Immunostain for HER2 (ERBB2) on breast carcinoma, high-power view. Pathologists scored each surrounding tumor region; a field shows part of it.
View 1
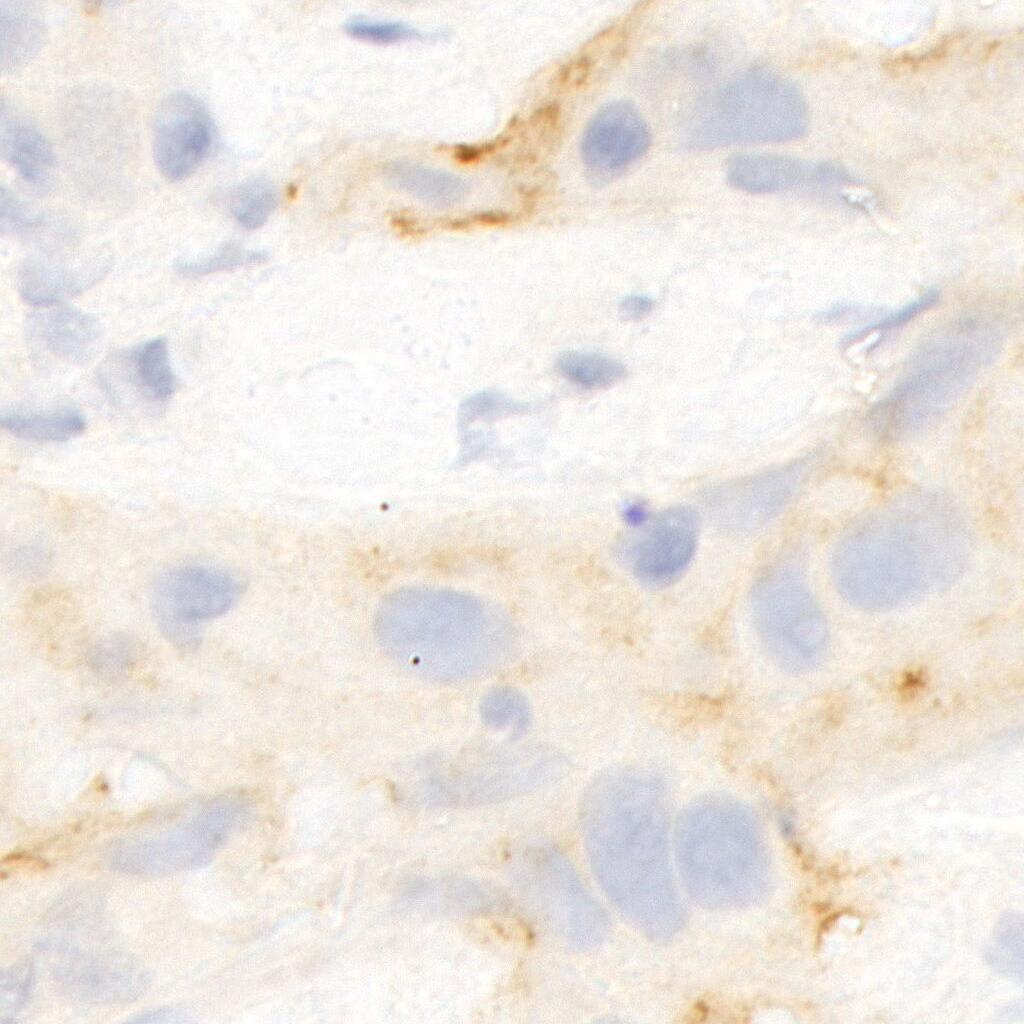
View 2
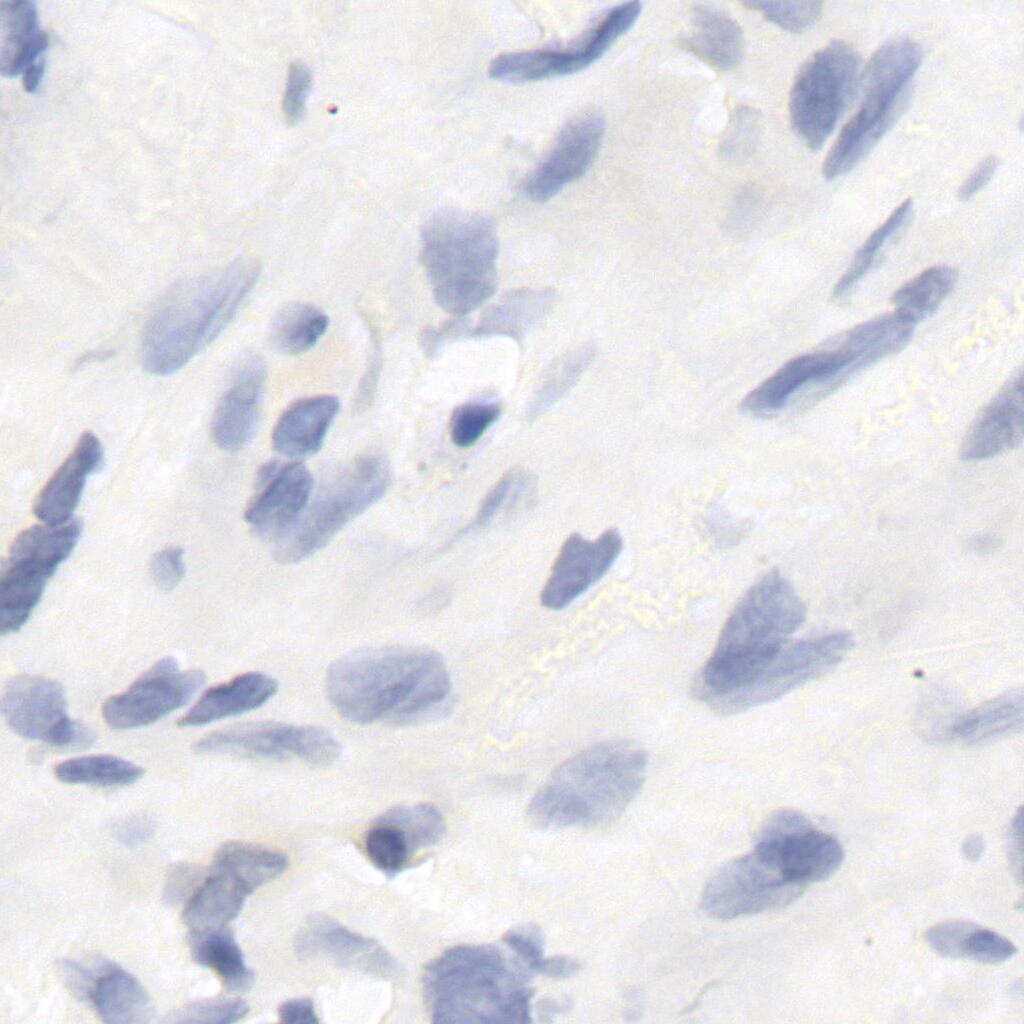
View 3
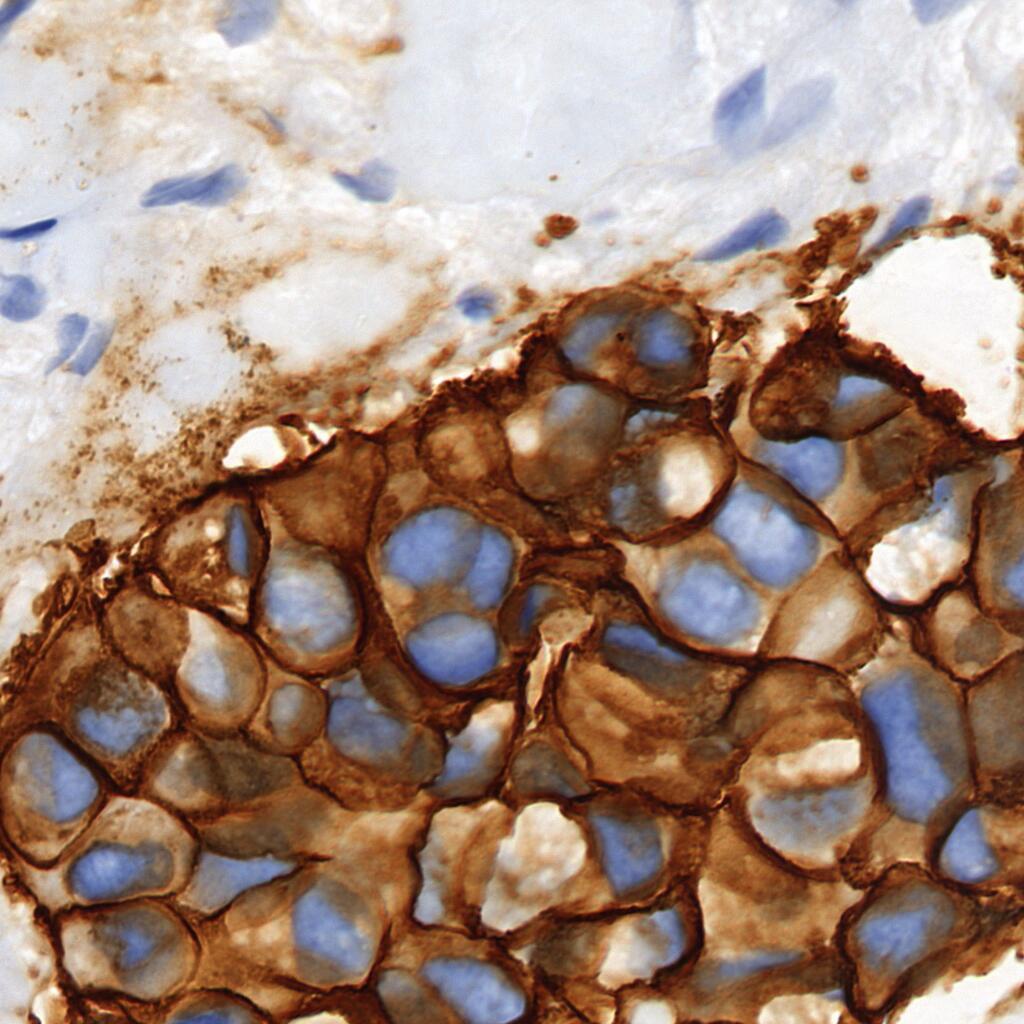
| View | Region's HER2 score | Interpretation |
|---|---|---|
| 1 | 1+ | negative |
| 2 | 0 | negative |
| 3 | 3+ | positive |